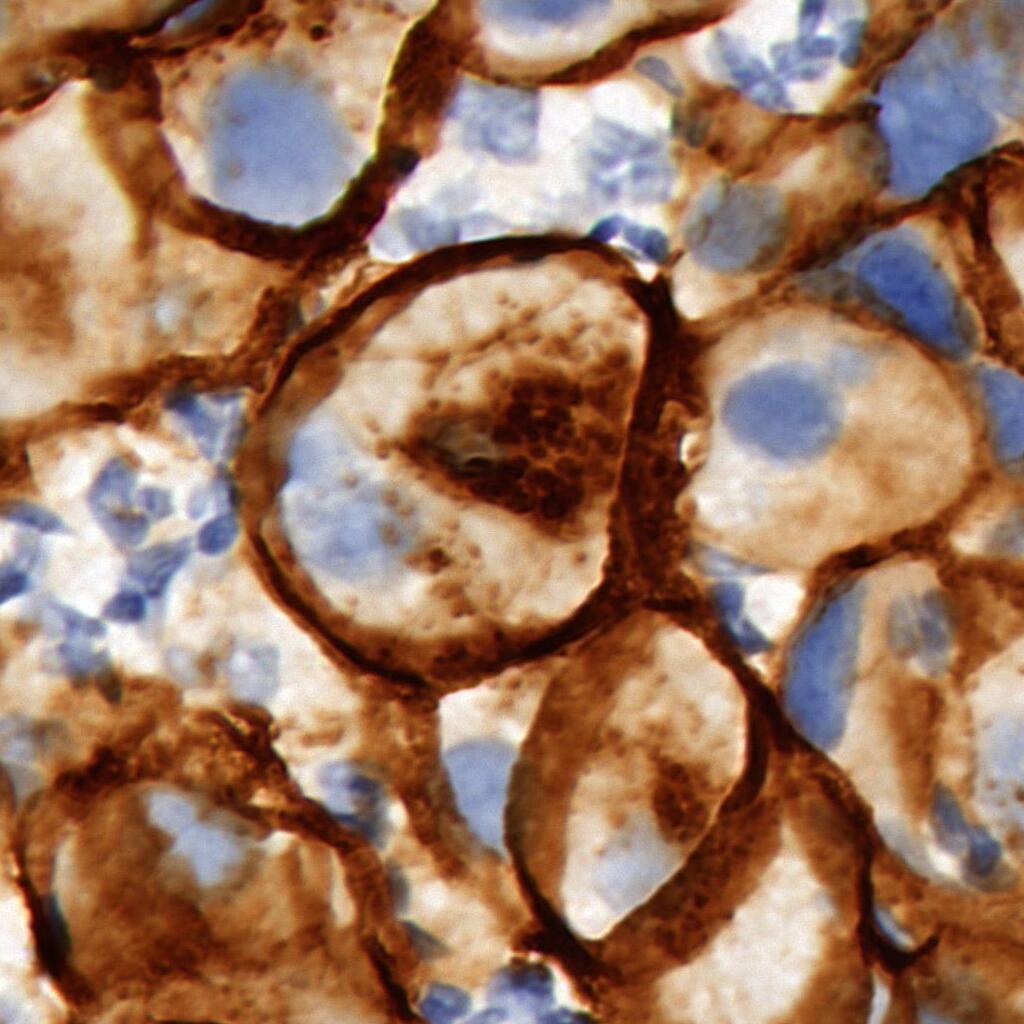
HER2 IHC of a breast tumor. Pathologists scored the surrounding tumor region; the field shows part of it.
IHC score of the tumor region: 3+
Interpretation: positive